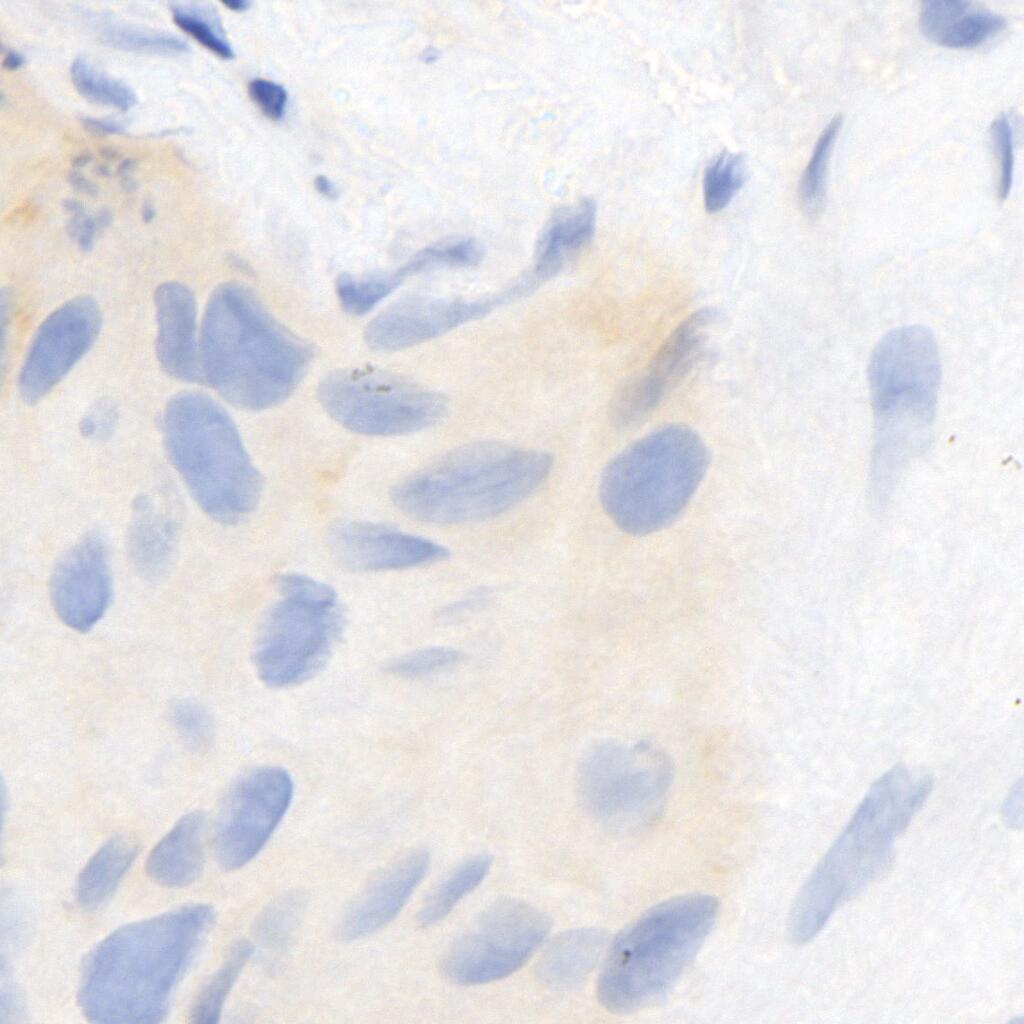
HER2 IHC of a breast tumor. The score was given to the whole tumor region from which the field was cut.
Region's HER2 IHC score: 0
Interpretation: negative